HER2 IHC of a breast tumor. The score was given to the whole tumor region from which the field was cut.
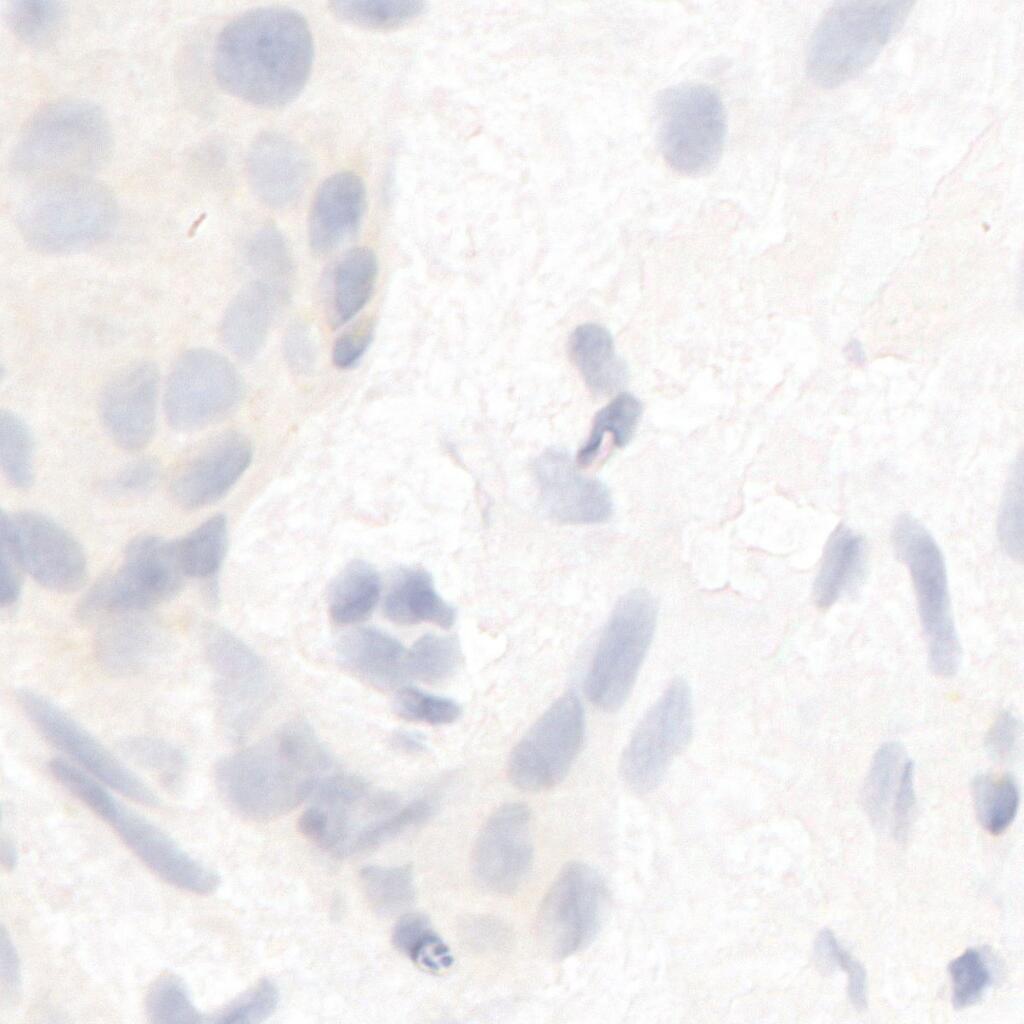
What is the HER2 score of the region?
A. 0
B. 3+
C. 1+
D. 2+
A. 0